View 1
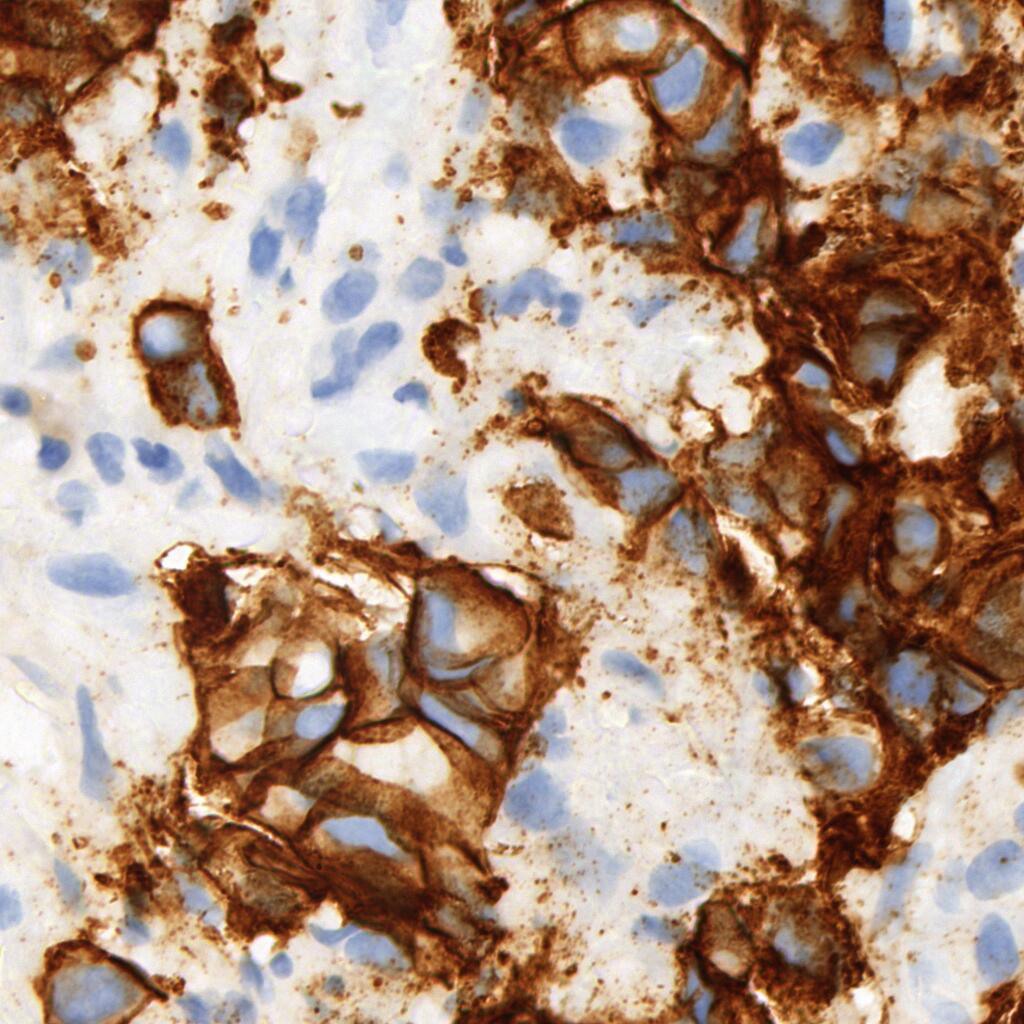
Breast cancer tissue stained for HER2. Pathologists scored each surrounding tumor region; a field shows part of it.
HER2 score of the region: 3+, positive. This score means intense, complete circumferential membrane staining in over 10% of tumor cells.
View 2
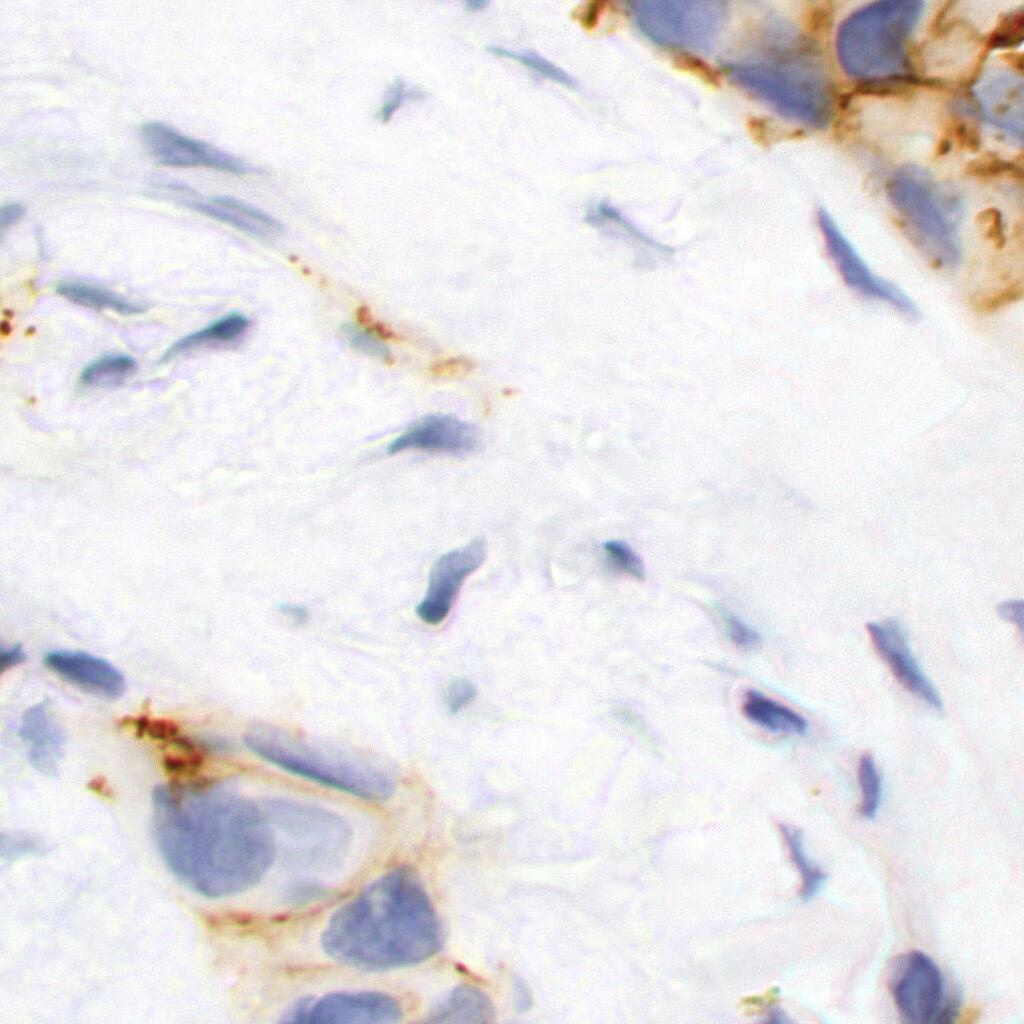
The region is negative for HER2 by immunohistochemistry (score 1+).
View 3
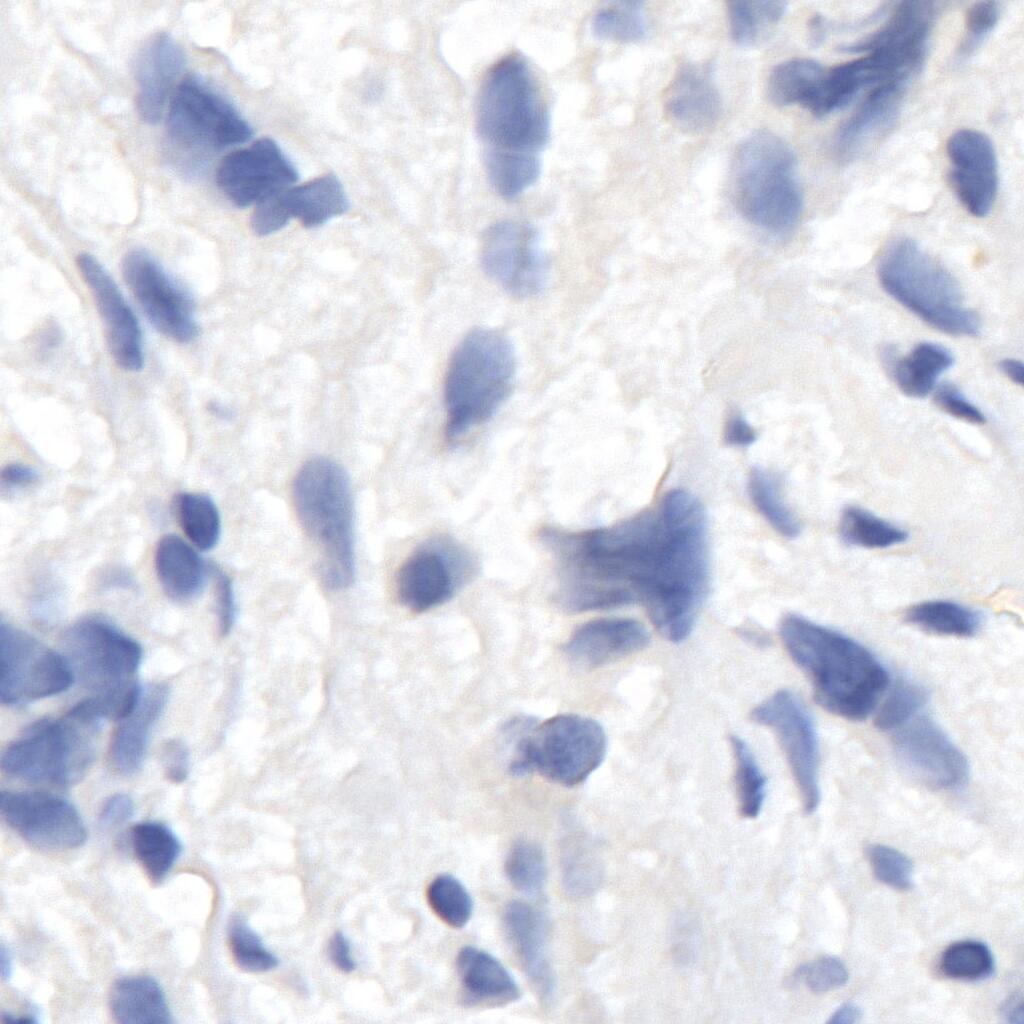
HER2 score of the region: 0, negative.